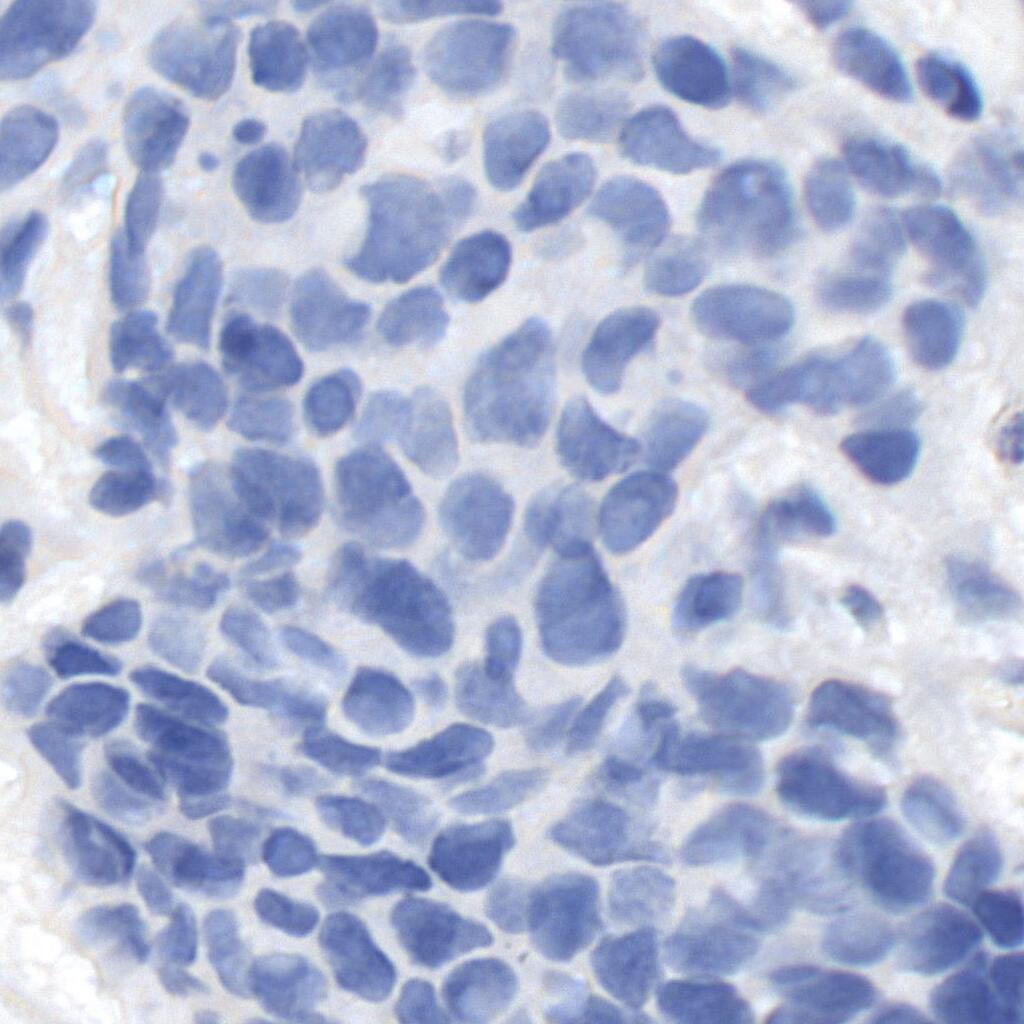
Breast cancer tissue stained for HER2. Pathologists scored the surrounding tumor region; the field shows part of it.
Region's HER2 IHC score: 0 (negative). A patient's HER2 score is read over the whole tumor, not one field.